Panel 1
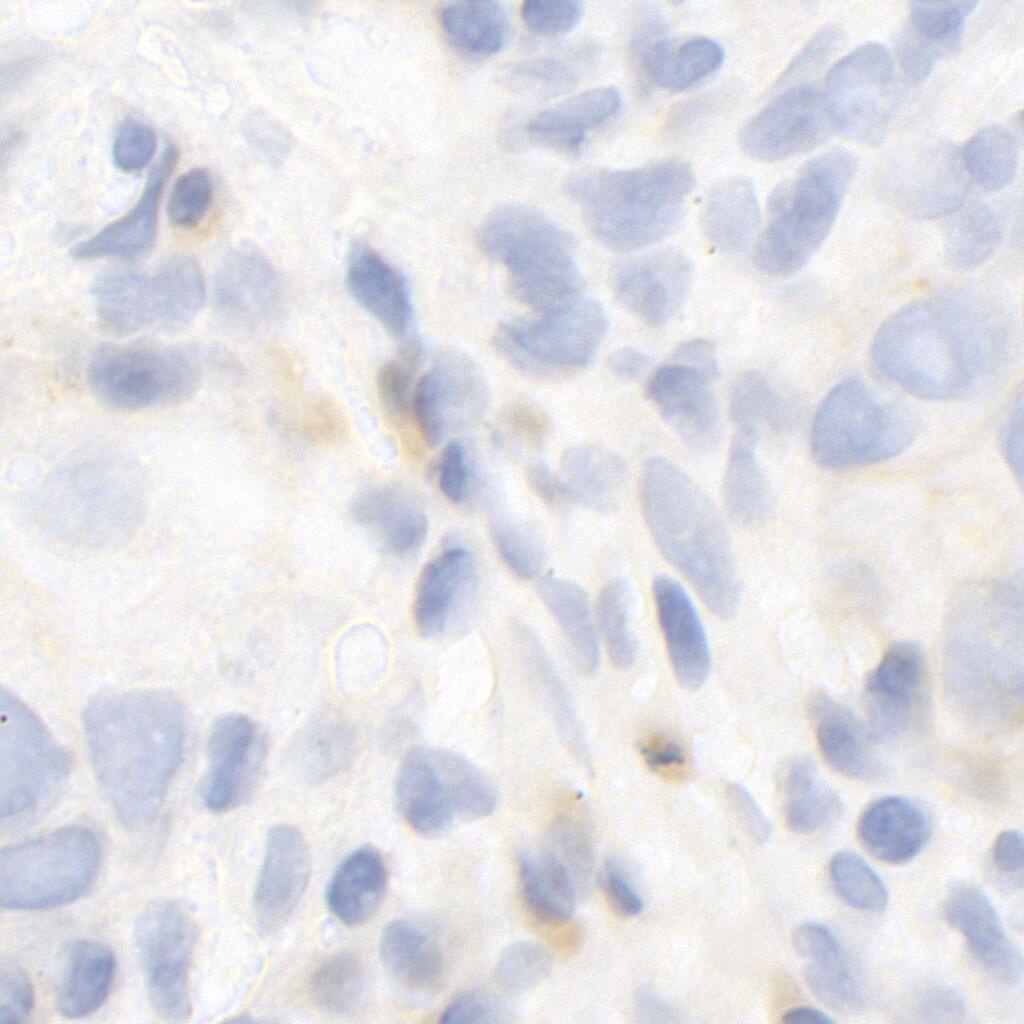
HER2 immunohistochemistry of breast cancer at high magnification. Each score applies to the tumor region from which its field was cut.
Region's HER2 IHC score: 0
Interpretation: negative
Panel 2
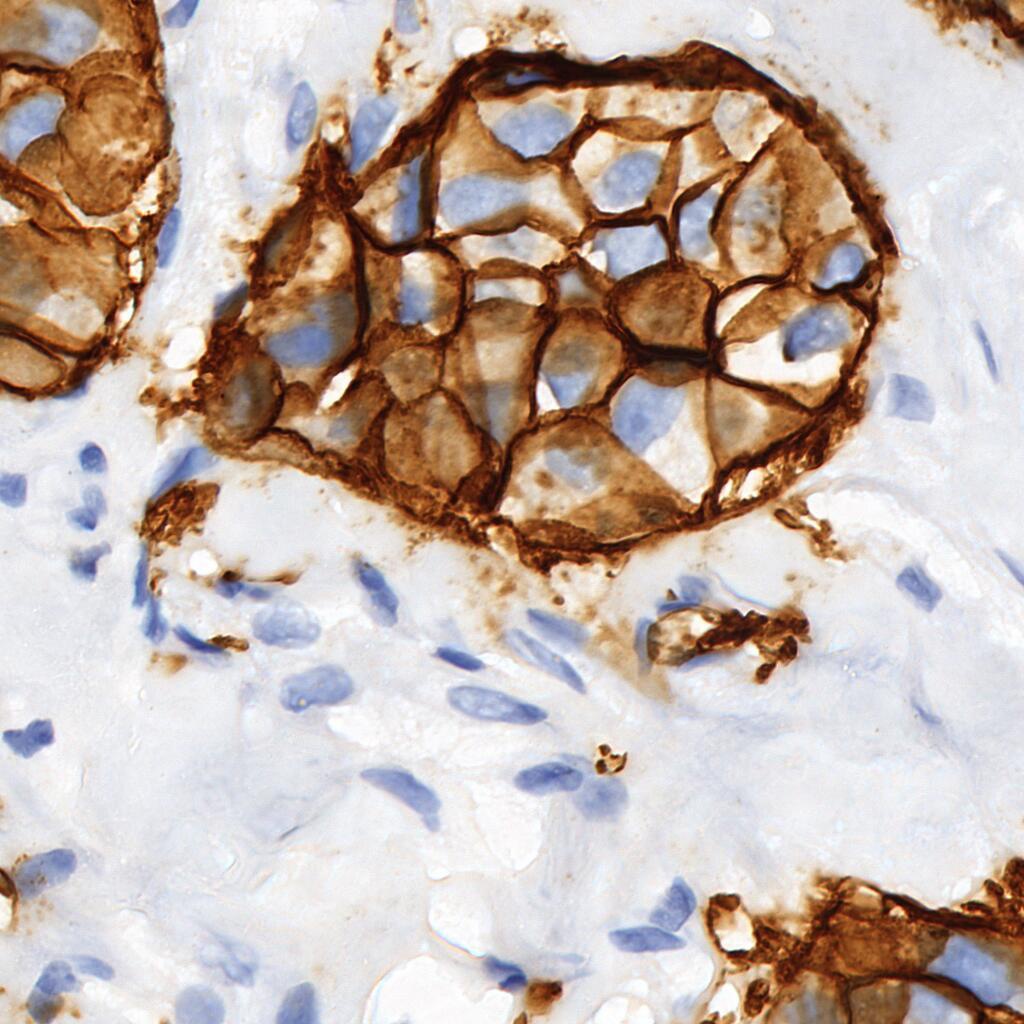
IHC score of the tumor region: 3+
Interpretation: positive